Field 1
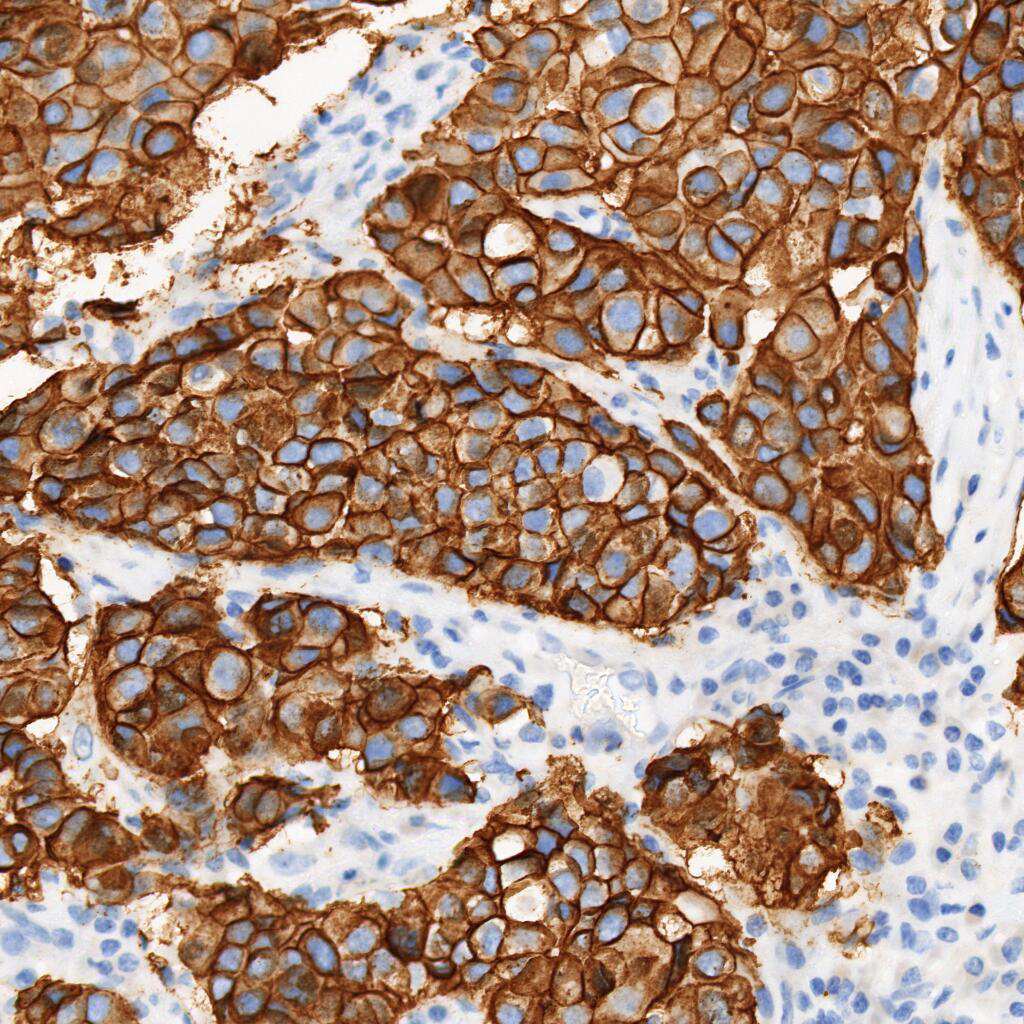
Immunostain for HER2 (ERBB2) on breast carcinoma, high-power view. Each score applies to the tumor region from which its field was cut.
The region scores 3+, a score defined as strong, complete circumferential membrane staining in more than 10% of tumor cells. The result is positive. A patient's HER2 score is read over the whole tumor, not one field.
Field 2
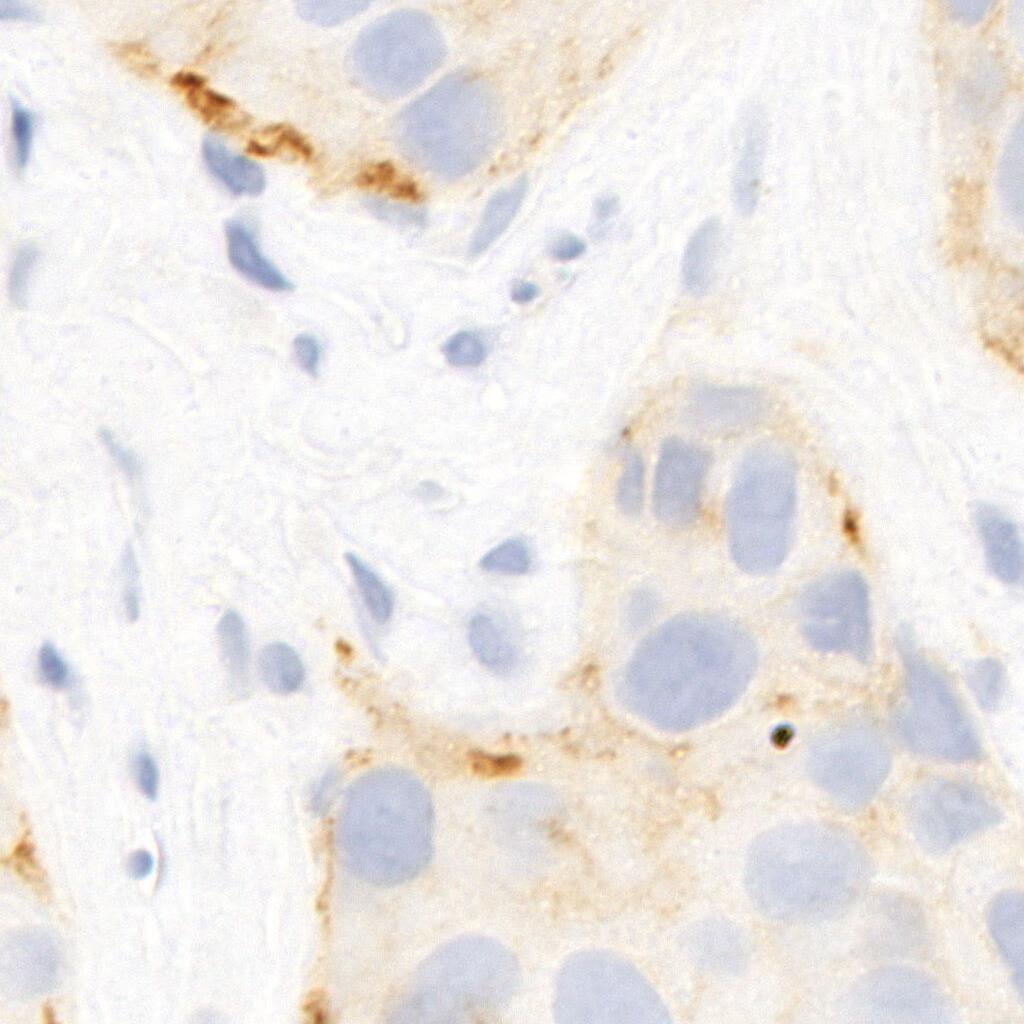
IHC score of the tumor region: 1+, negative.